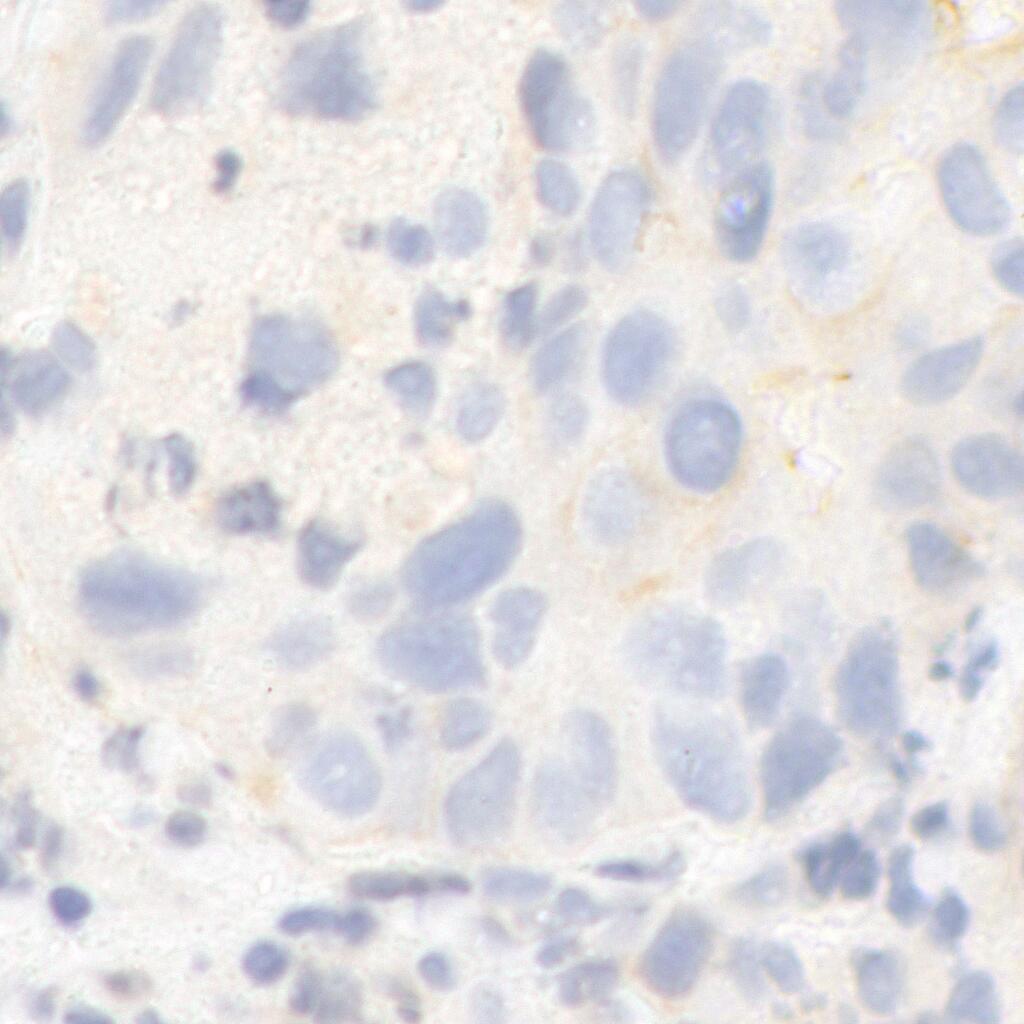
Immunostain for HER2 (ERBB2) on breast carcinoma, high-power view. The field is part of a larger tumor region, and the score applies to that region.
HER2 score of the region: 0 (negative).